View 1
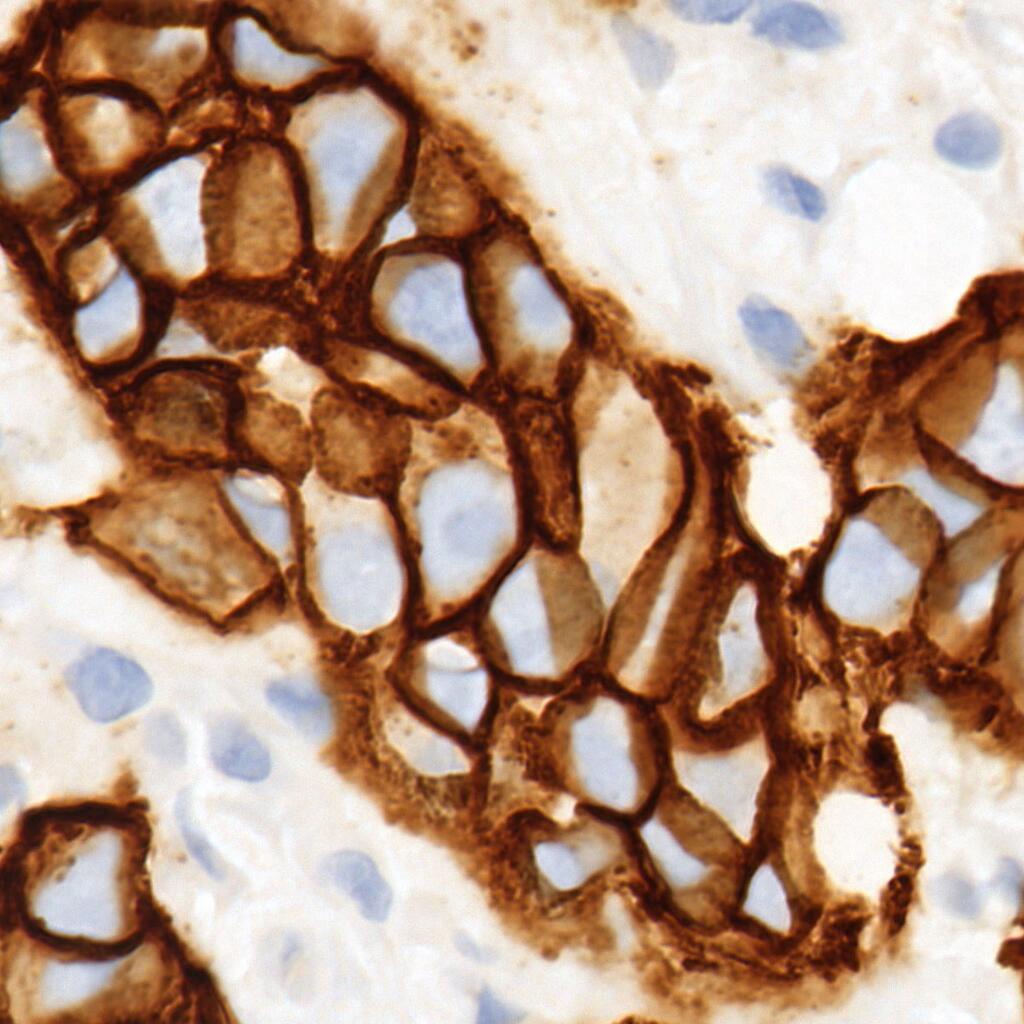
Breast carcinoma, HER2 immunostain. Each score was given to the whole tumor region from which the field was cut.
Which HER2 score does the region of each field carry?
The region is positive for HER2 by immunohistochemistry (score 3+).
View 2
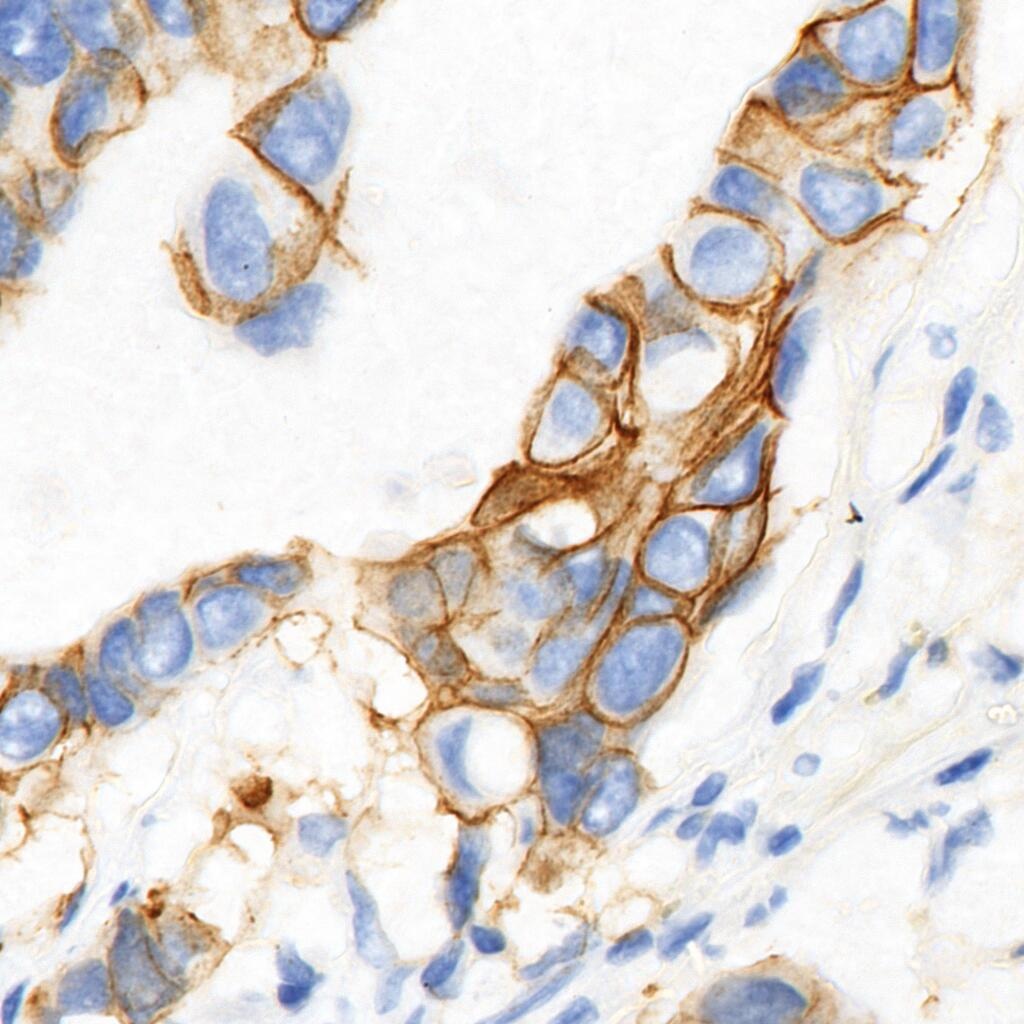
HER2 score of the region: 2+, equivocal. This score means weak to moderate circumferential membrane staining in over 10% of tumor cells.
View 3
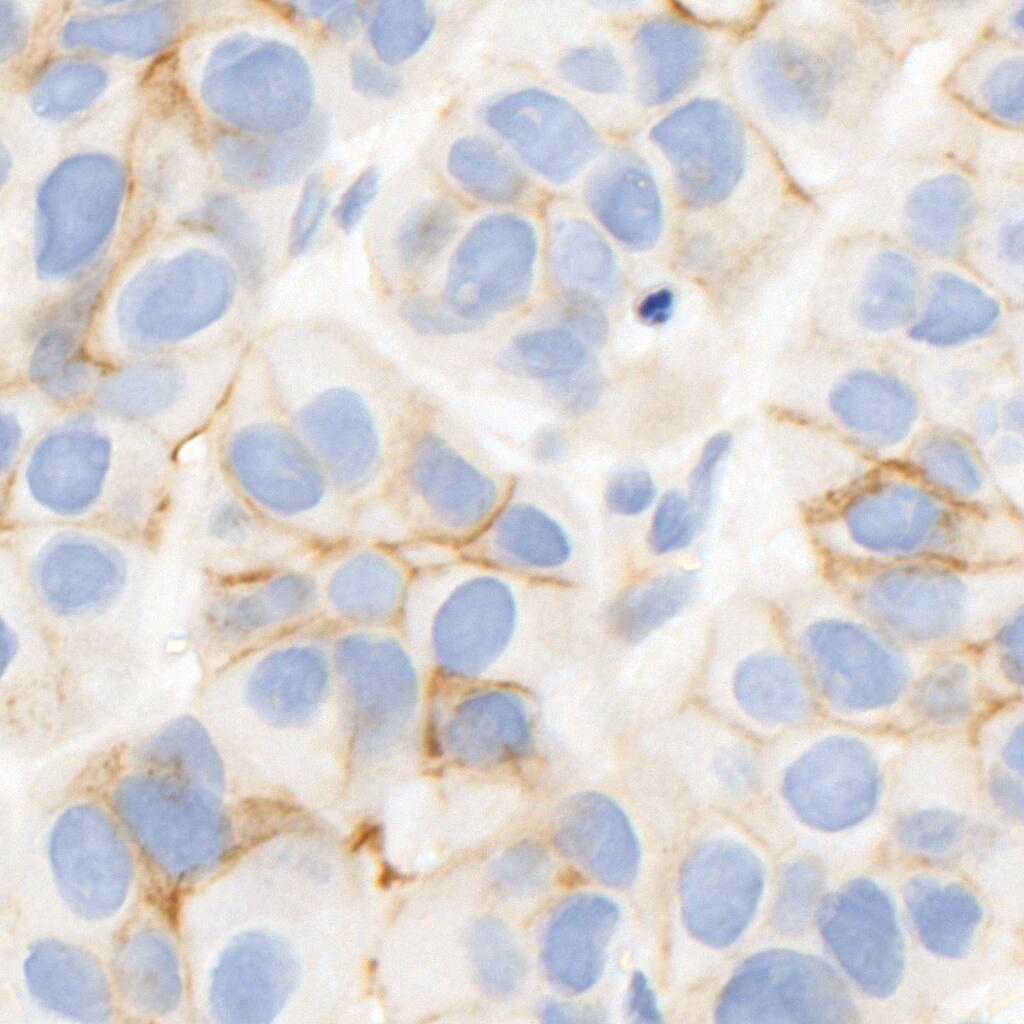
Region's HER2 IHC score: 1+, negative.